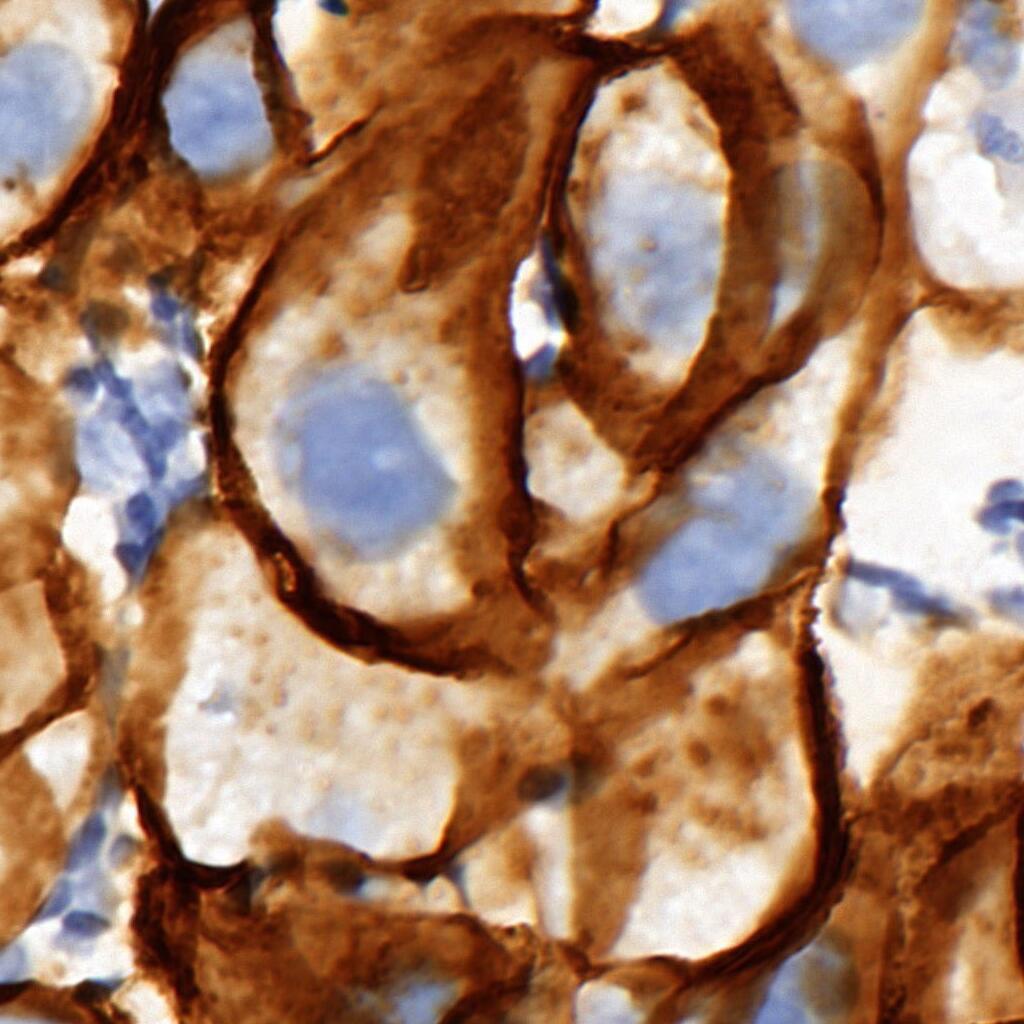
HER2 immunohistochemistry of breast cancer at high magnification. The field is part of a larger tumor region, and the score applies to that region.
HER2 score of the region: 3+
Interpretation: positive